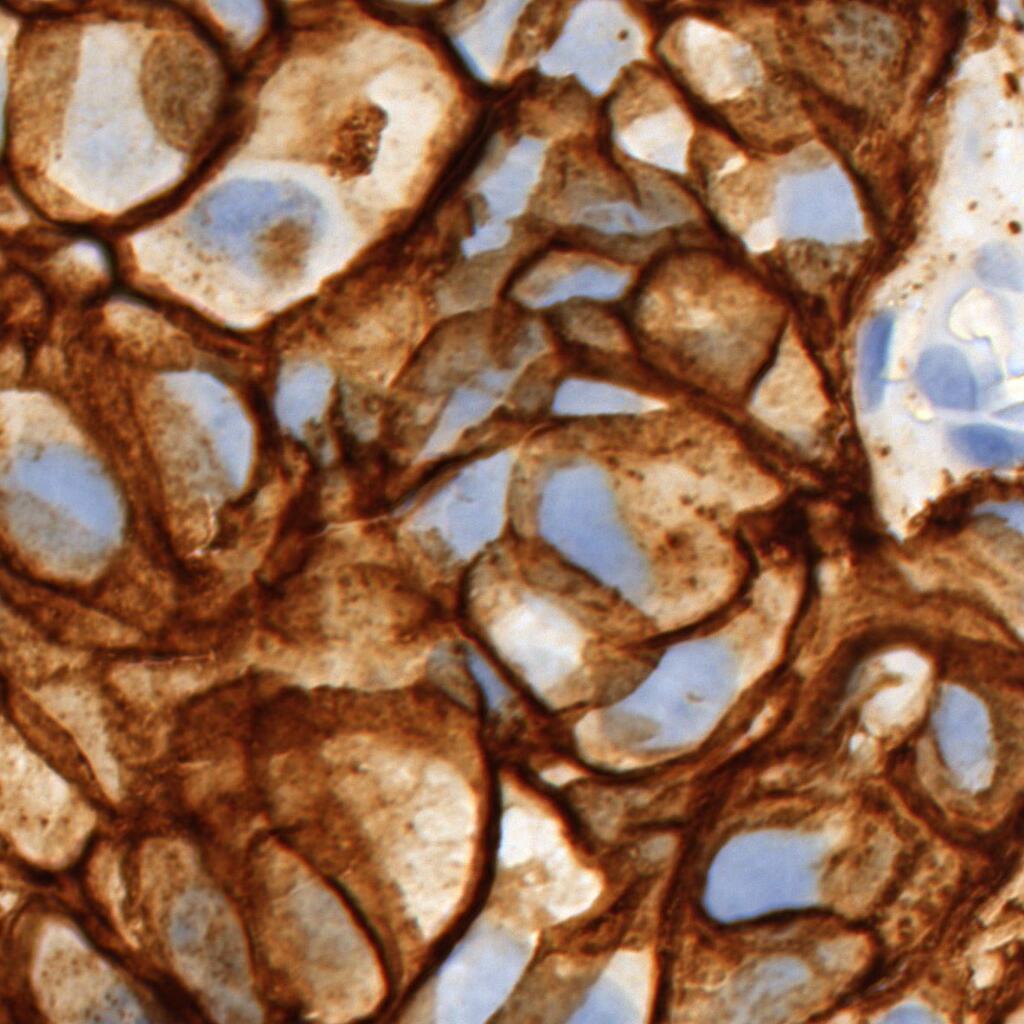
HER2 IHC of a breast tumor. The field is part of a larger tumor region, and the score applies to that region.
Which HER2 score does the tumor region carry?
The region scores 3+, a score defined as intense, complete circumferential membrane staining in over 10% of tumor cells. The result is positive.